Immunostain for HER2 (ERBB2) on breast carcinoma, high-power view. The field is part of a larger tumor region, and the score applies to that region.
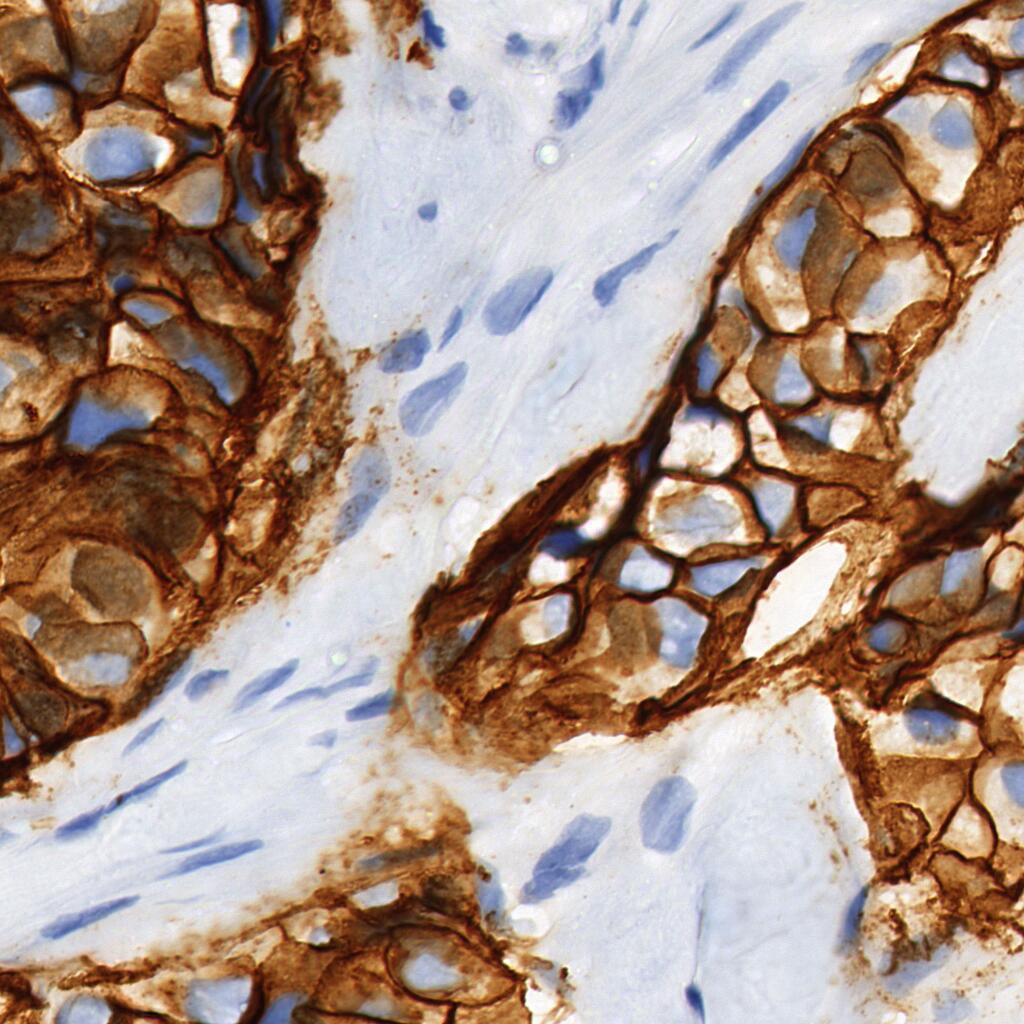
IHC score of the tumor region: 3+ (positive).